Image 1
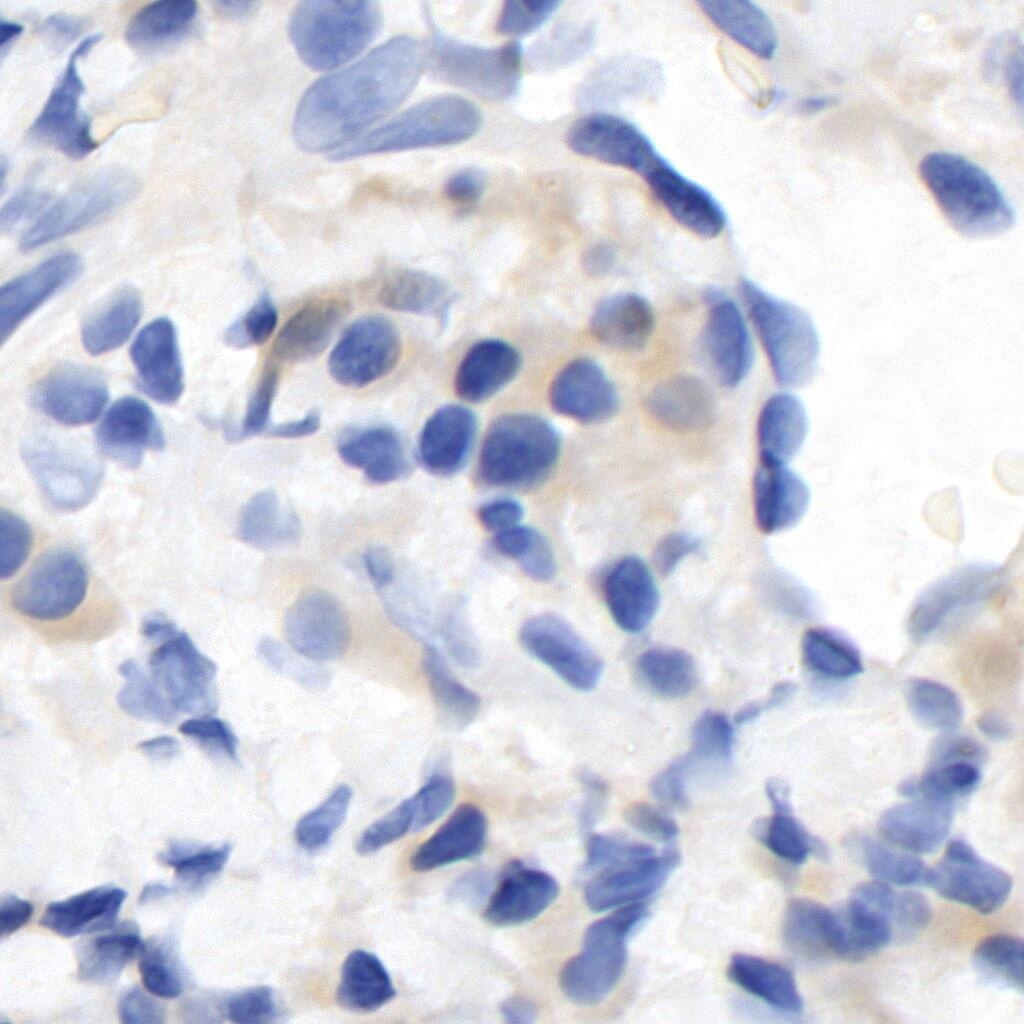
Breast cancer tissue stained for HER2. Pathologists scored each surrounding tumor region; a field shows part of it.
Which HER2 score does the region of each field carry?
The region is negative for HER2 by immunohistochemistry (score 0).
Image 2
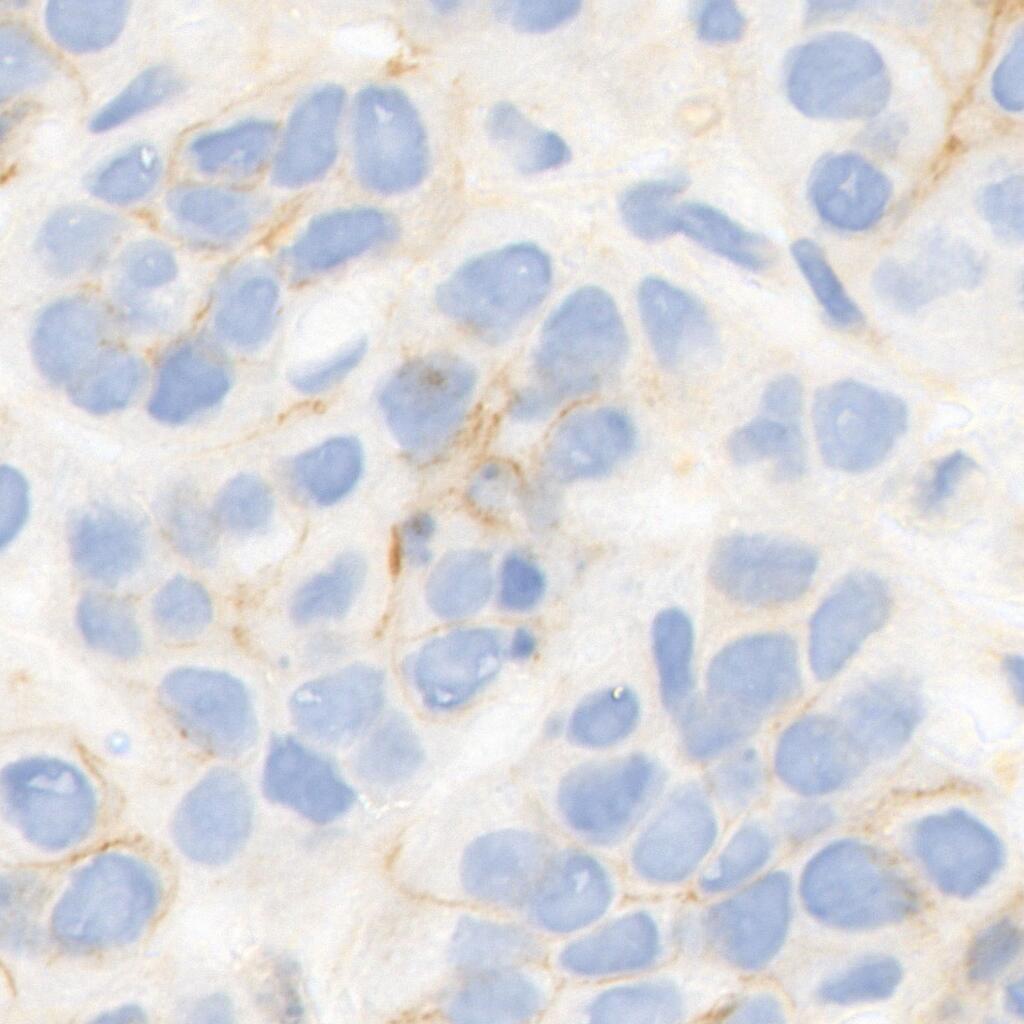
IHC score of the tumor region: 1+, negative.